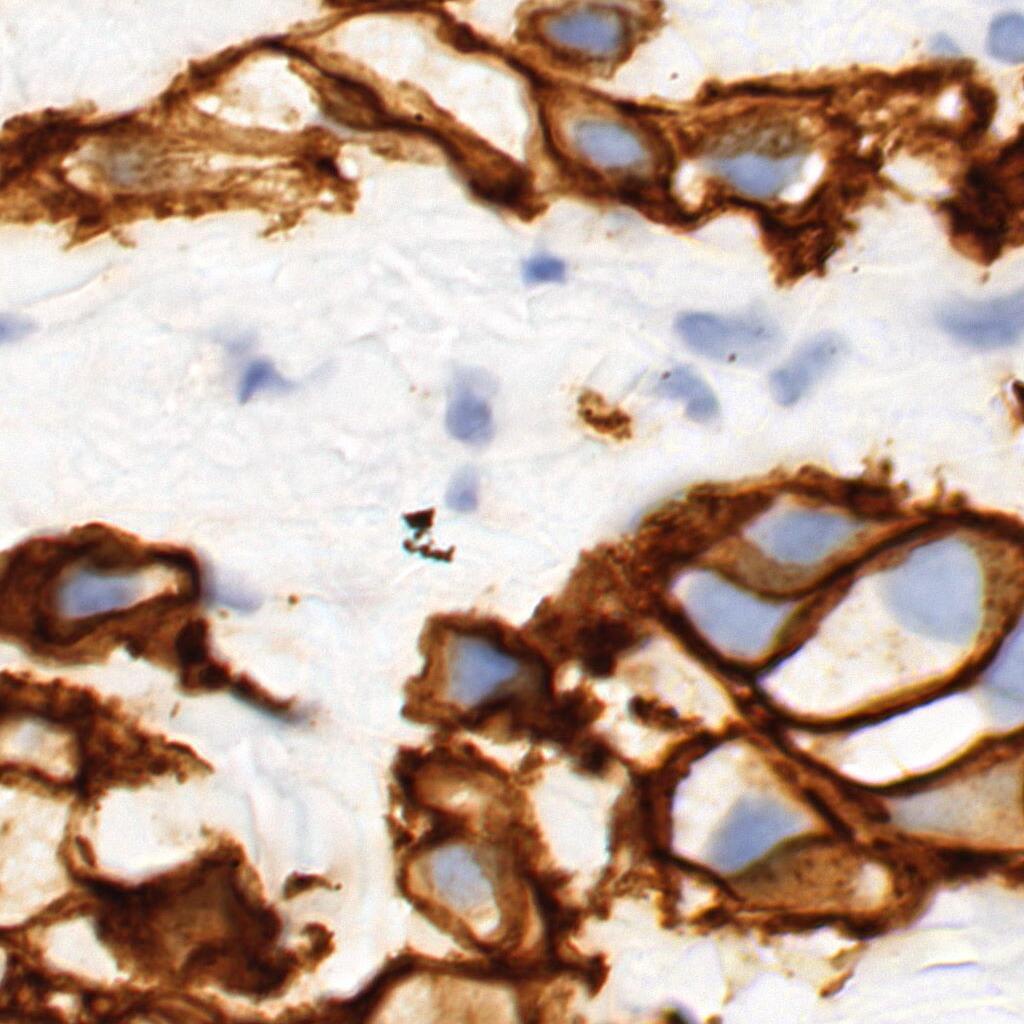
Immunostain for HER2 (ERBB2) on breast carcinoma, high-power view.
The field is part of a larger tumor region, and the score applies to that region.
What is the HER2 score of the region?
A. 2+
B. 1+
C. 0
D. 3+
D. 3+